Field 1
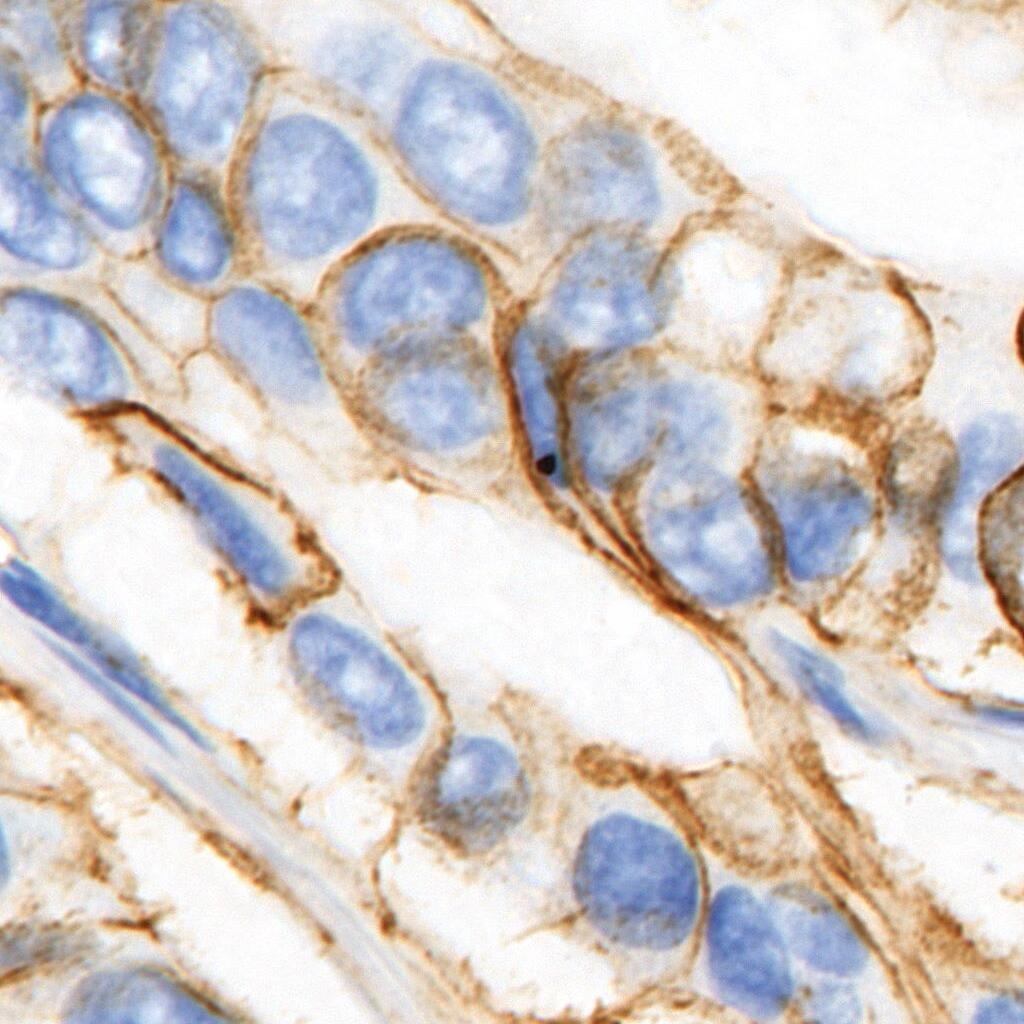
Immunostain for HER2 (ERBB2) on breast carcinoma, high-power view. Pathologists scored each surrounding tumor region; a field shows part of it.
The region scores 2+, which is equivocal.
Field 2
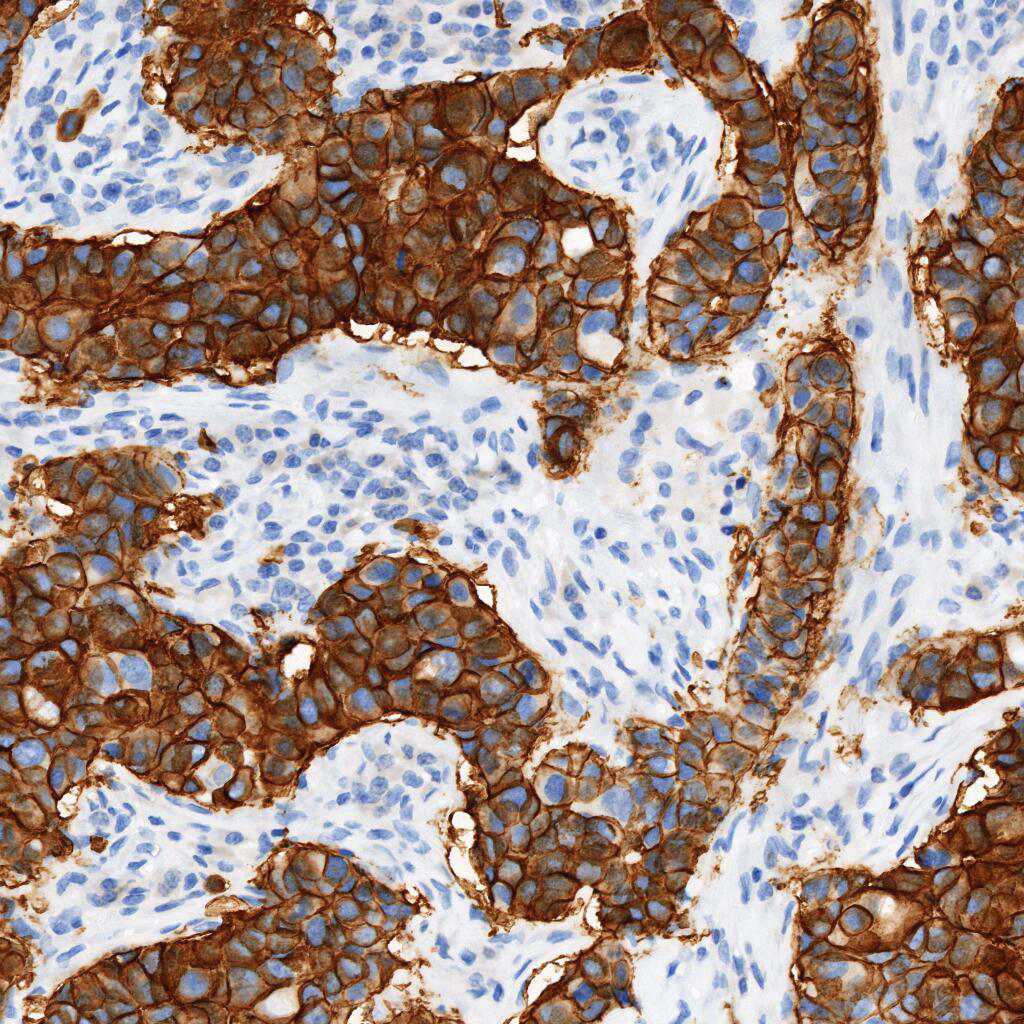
HER2 score of the region: 3+, positive.
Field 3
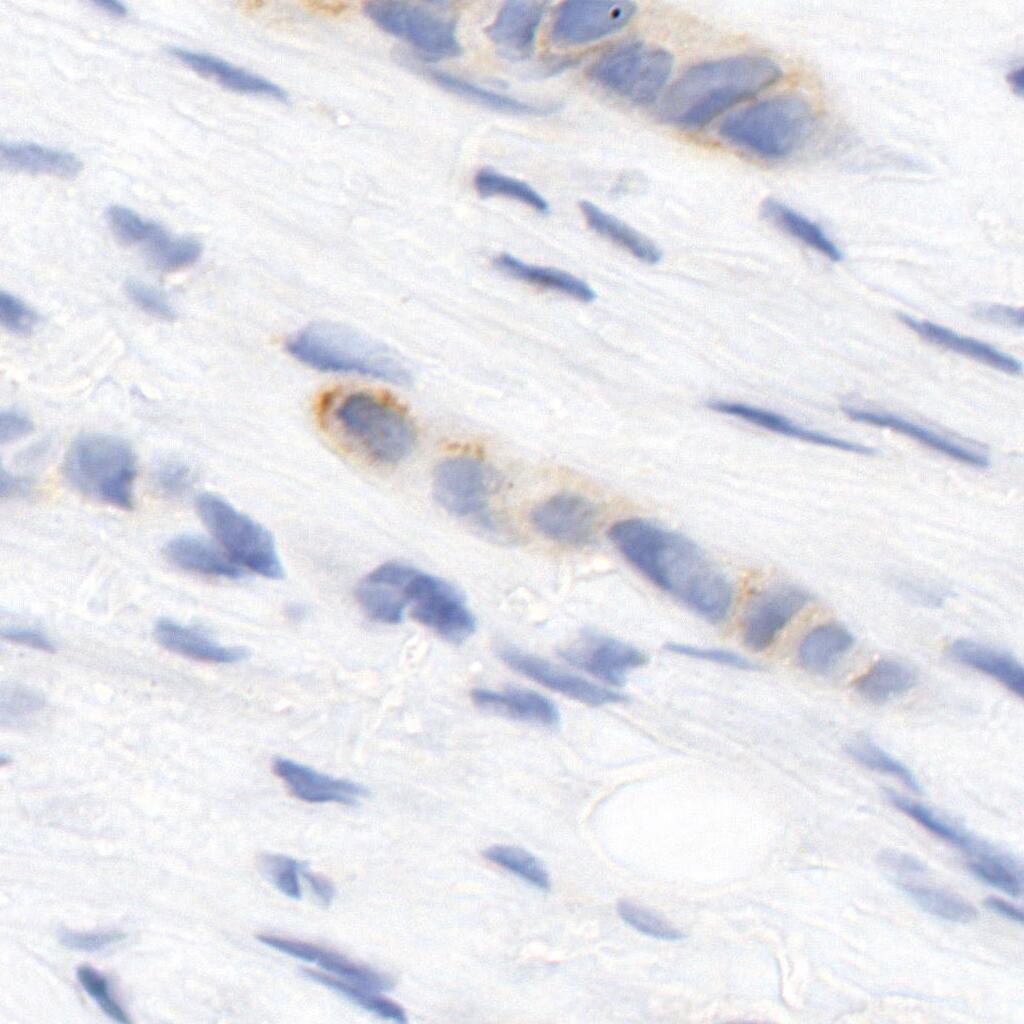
The region is negative for HER2 by immunohistochemistry (score 1+).